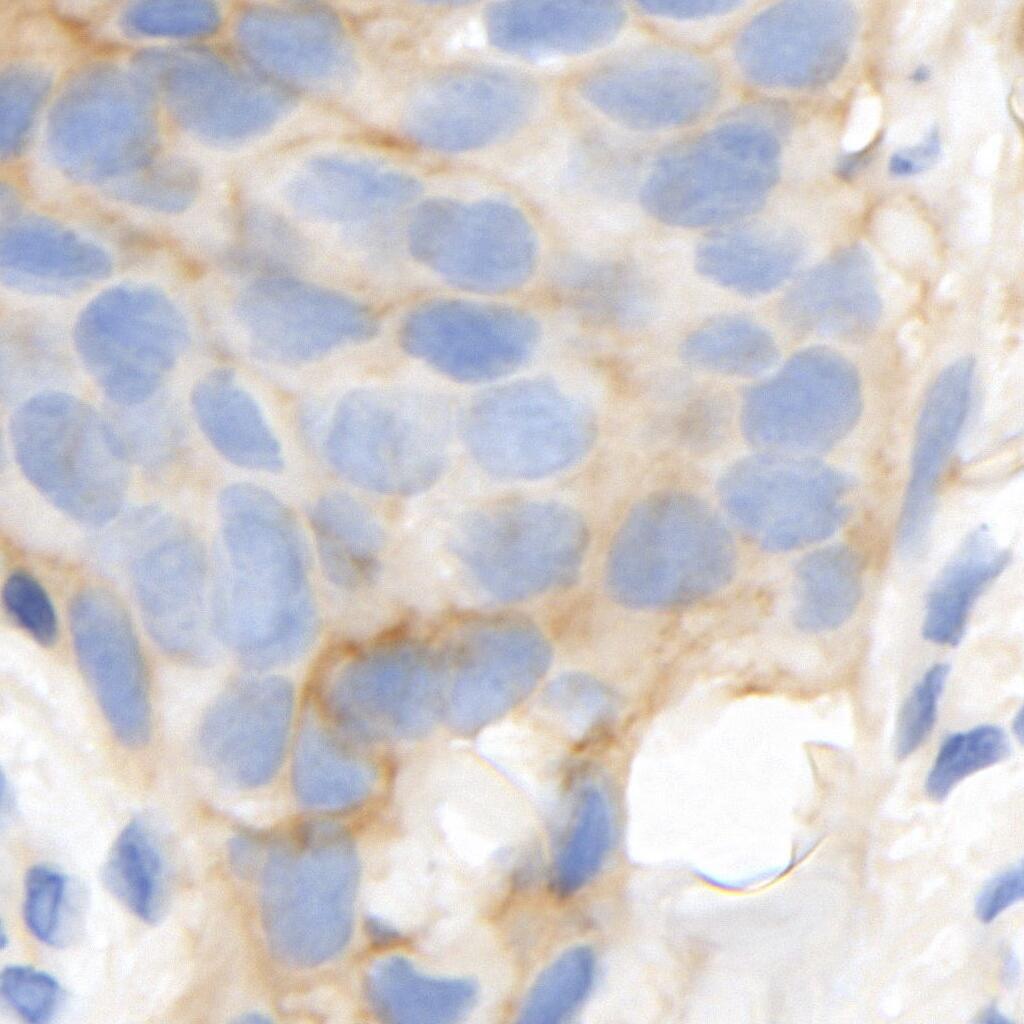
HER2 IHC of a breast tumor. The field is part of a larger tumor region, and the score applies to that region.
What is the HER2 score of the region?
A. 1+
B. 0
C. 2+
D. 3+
A. 1+